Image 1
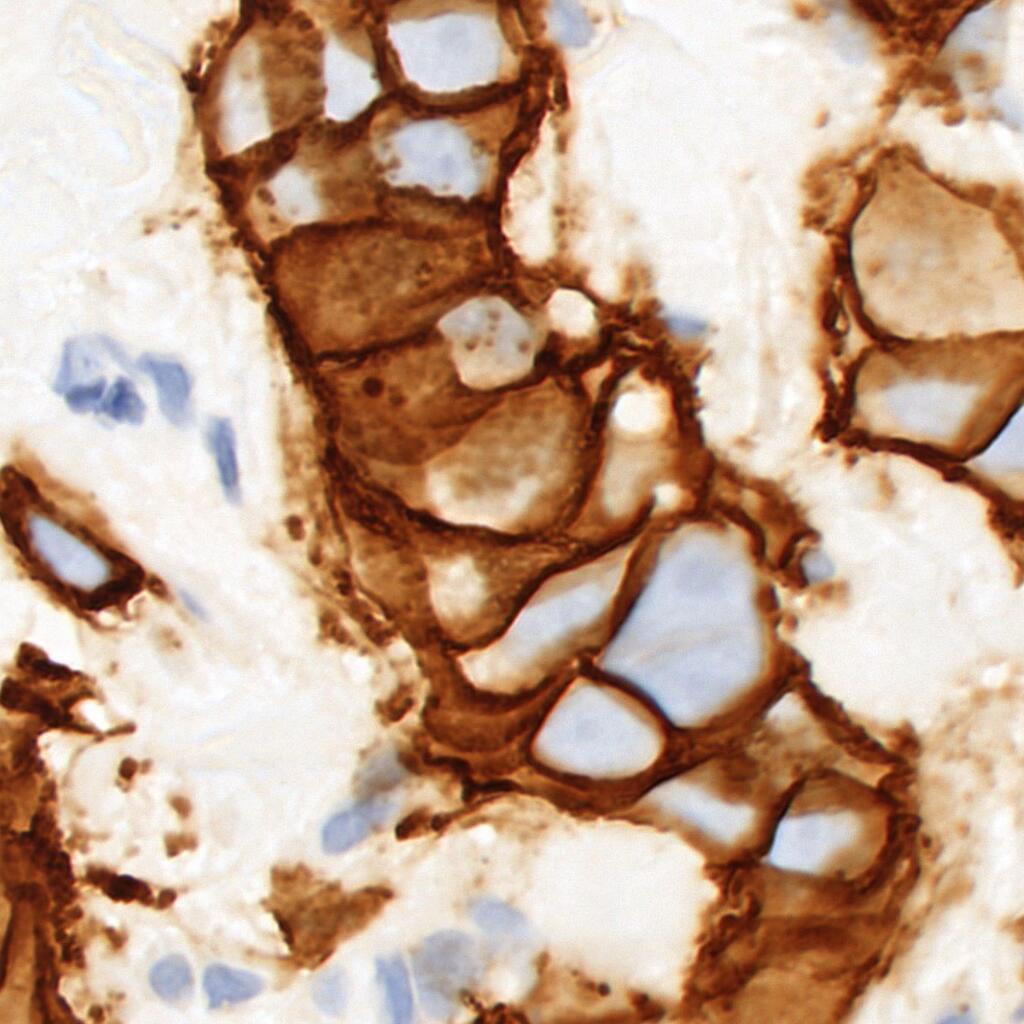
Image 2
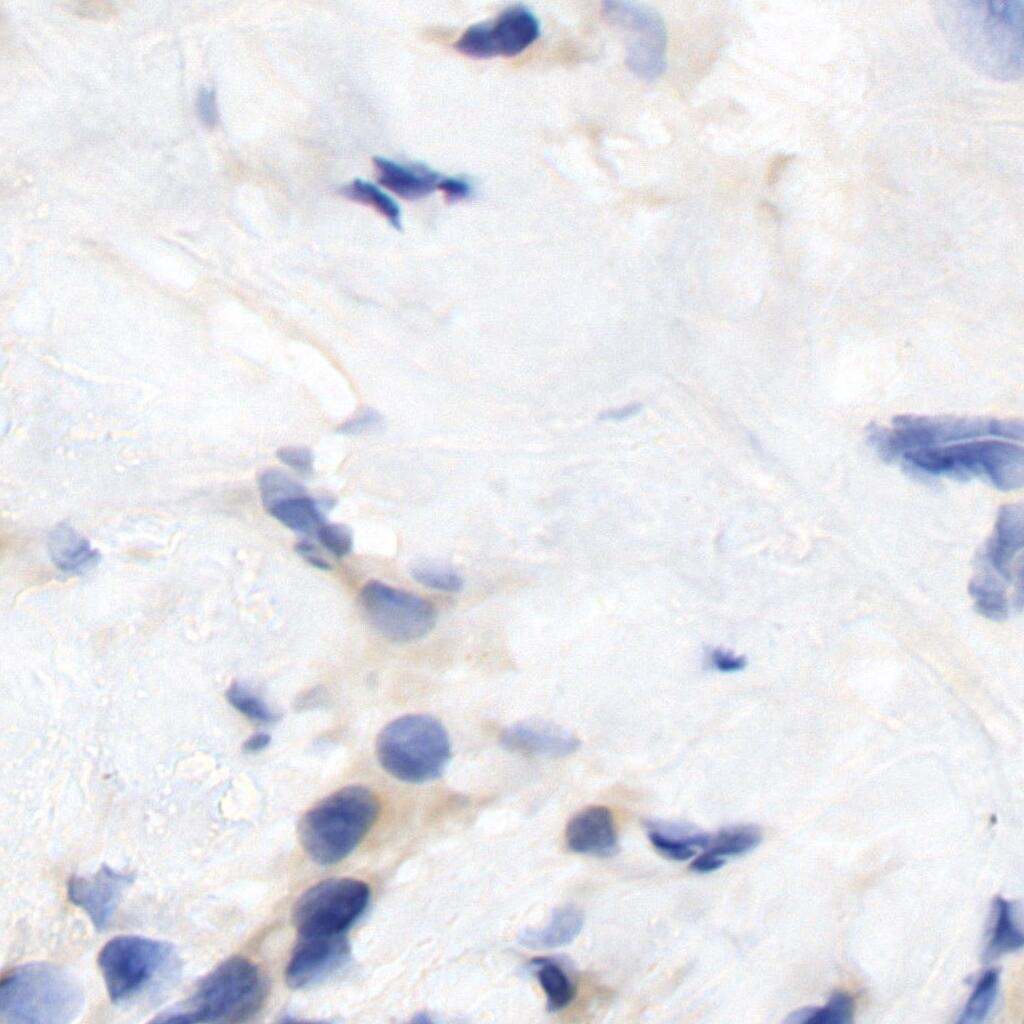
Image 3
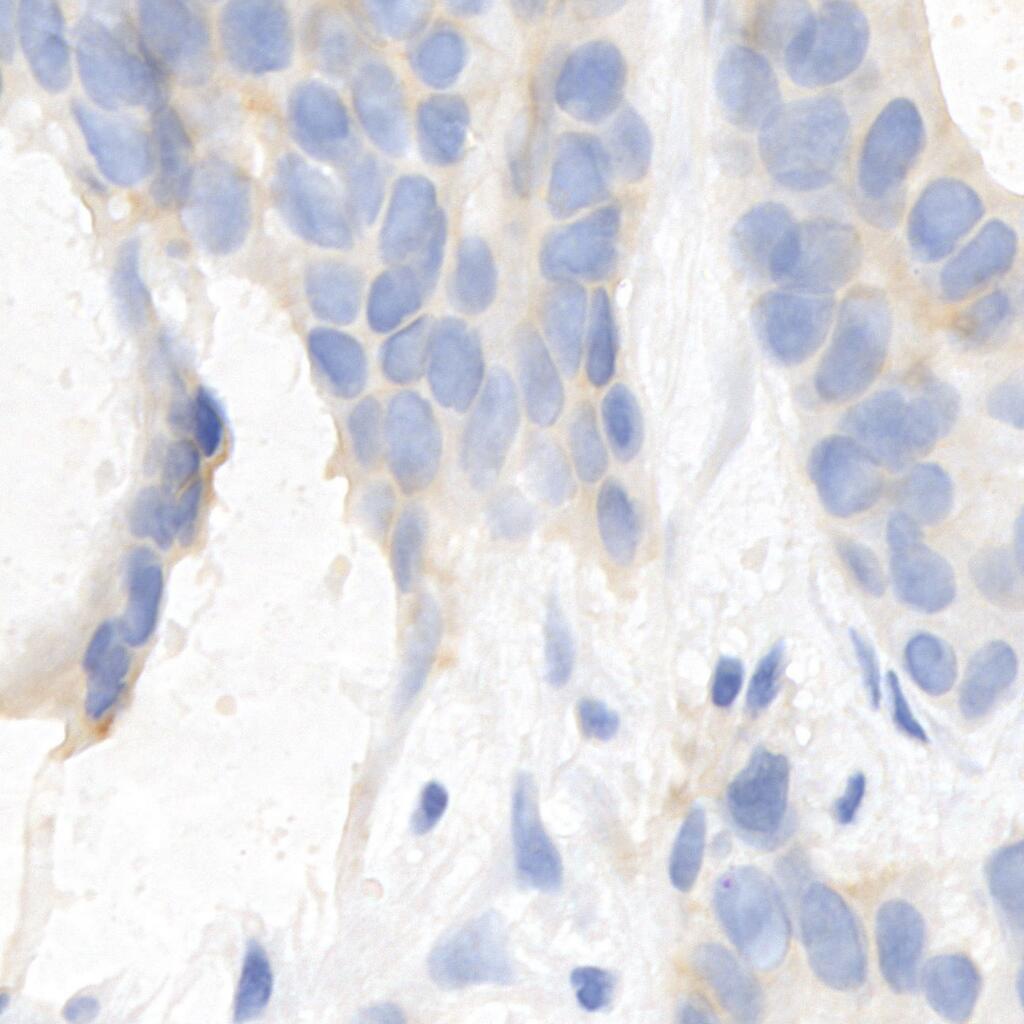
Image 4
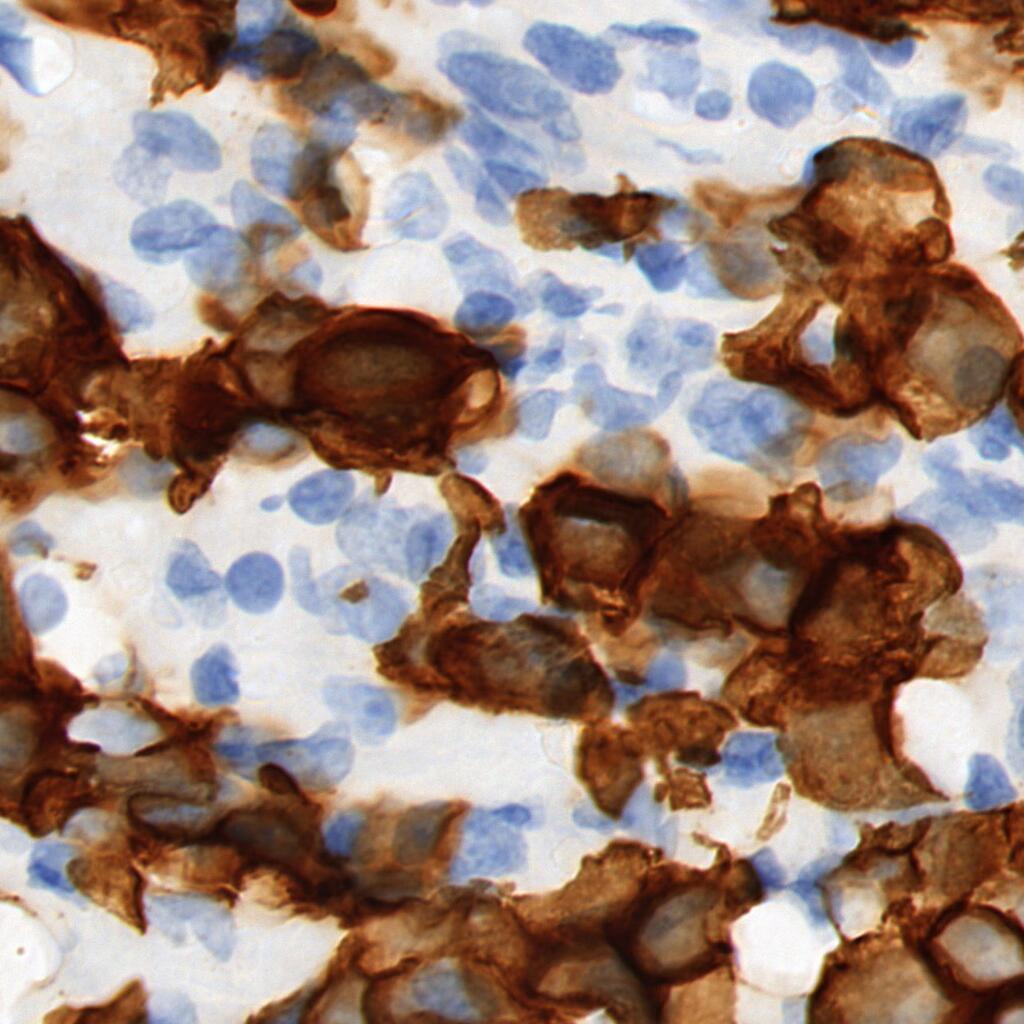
Immunostain for HER2 (ERBB2) on breast carcinoma, high-power view.
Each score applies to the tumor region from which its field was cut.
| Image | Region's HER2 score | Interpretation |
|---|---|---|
| 1 | 3+ | positive |
| 2 | 0 | negative |
| 3 | 1+ | negative |
| 4 | 3+ | positive |